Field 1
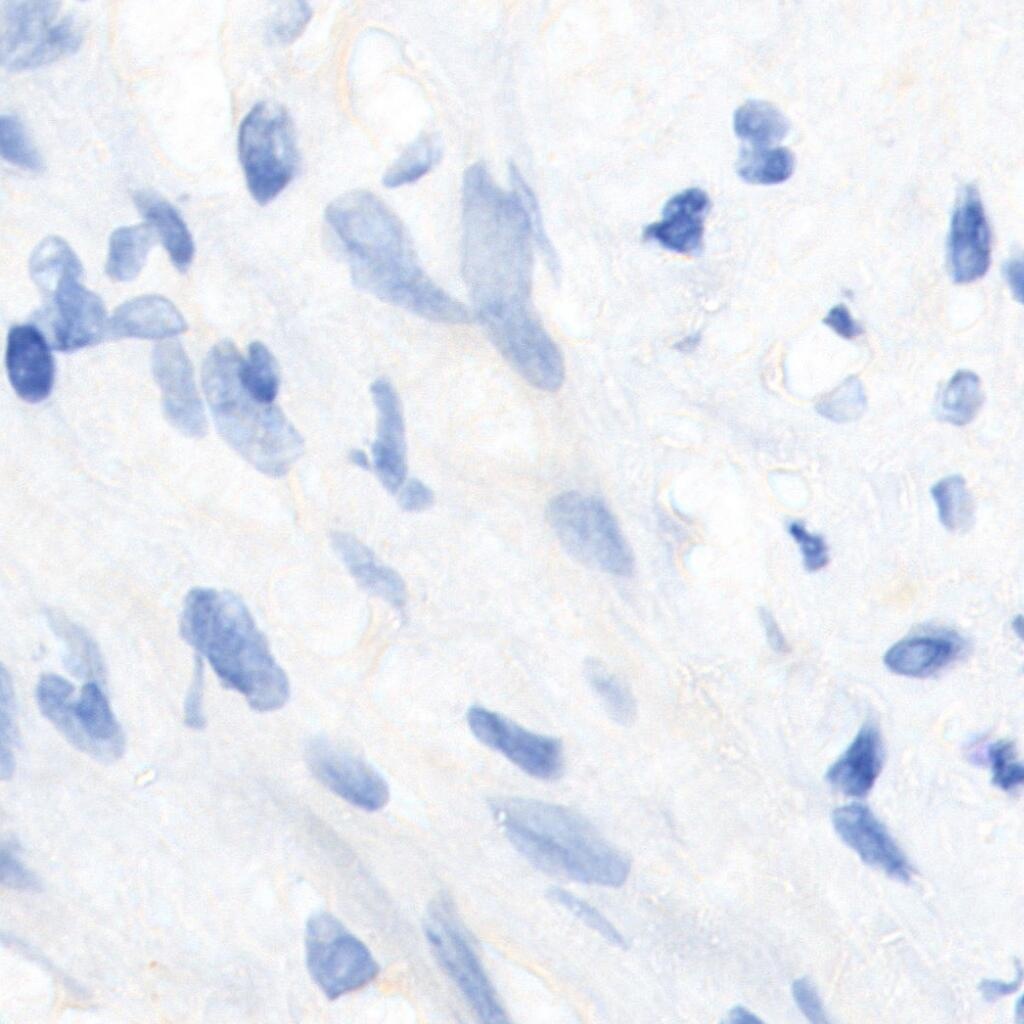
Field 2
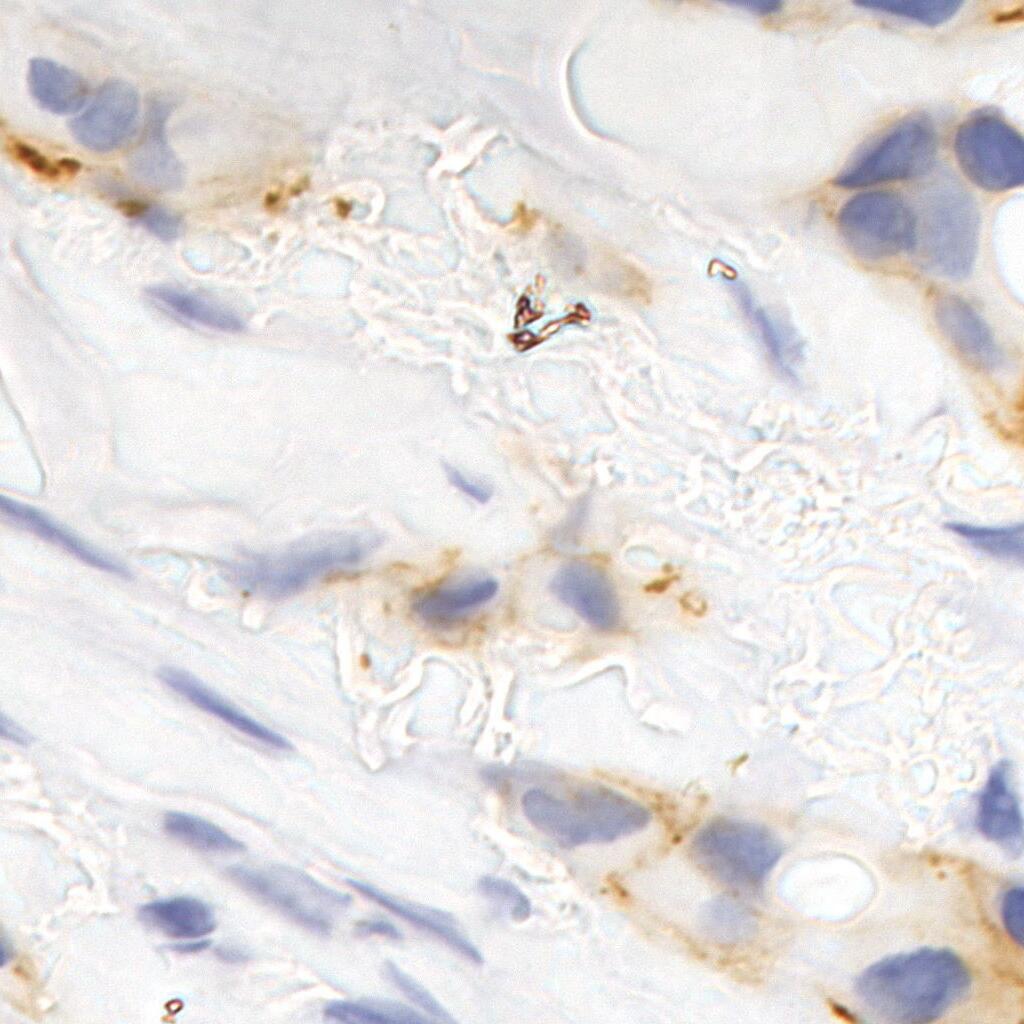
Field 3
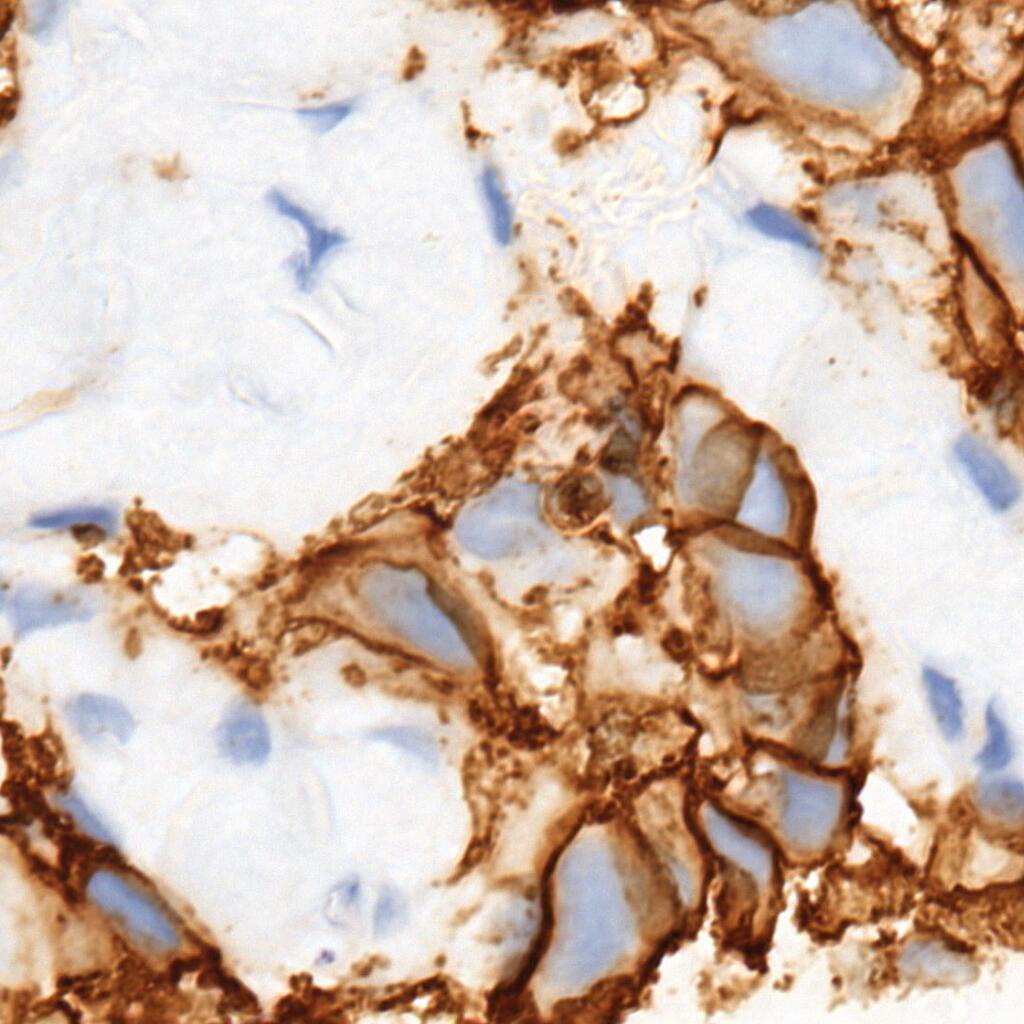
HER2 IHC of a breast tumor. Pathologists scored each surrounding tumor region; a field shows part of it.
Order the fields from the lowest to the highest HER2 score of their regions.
Field 1 (0), Field 2 (1+), Field 3 (3+).
Field 1: negative.
Field 2: negative.
Field 3: positive.